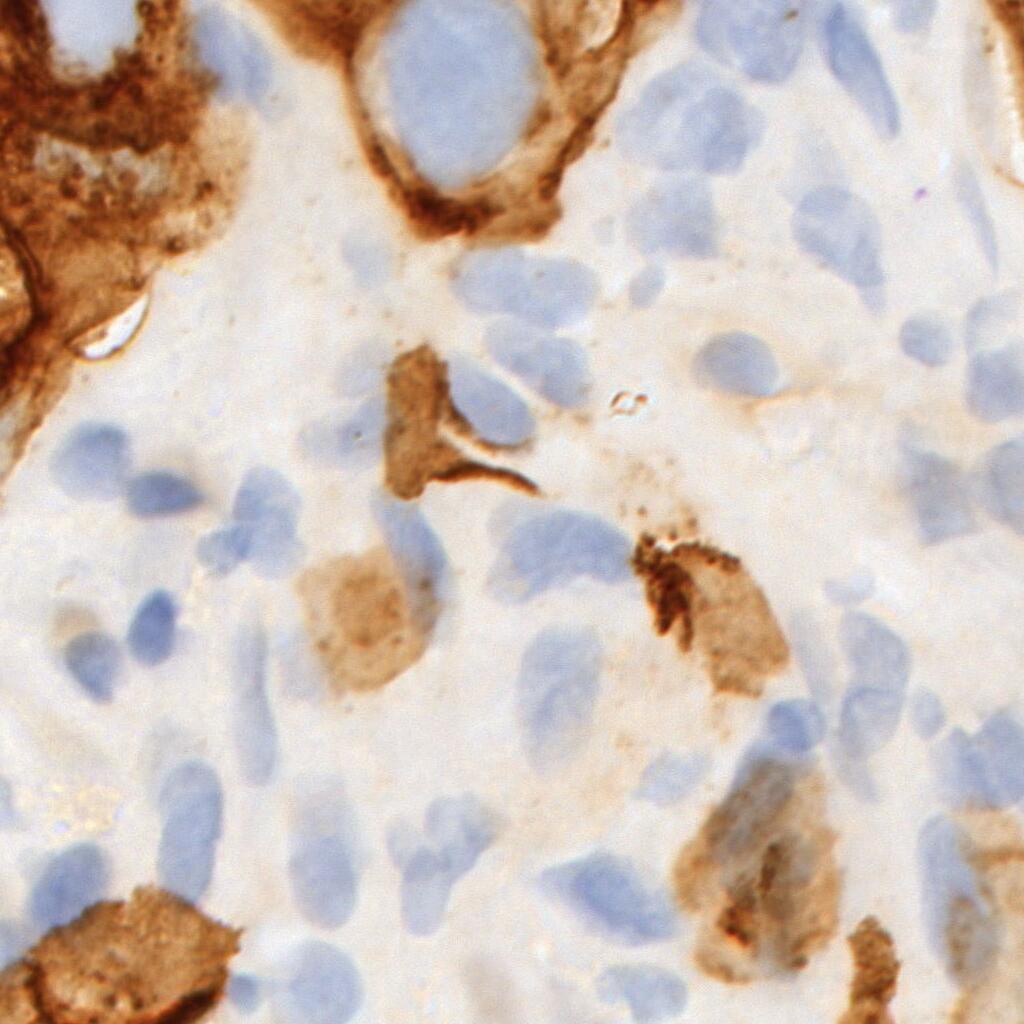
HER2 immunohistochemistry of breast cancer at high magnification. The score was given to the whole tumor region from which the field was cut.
HER2 score of the region: 3+
Interpretation: positive